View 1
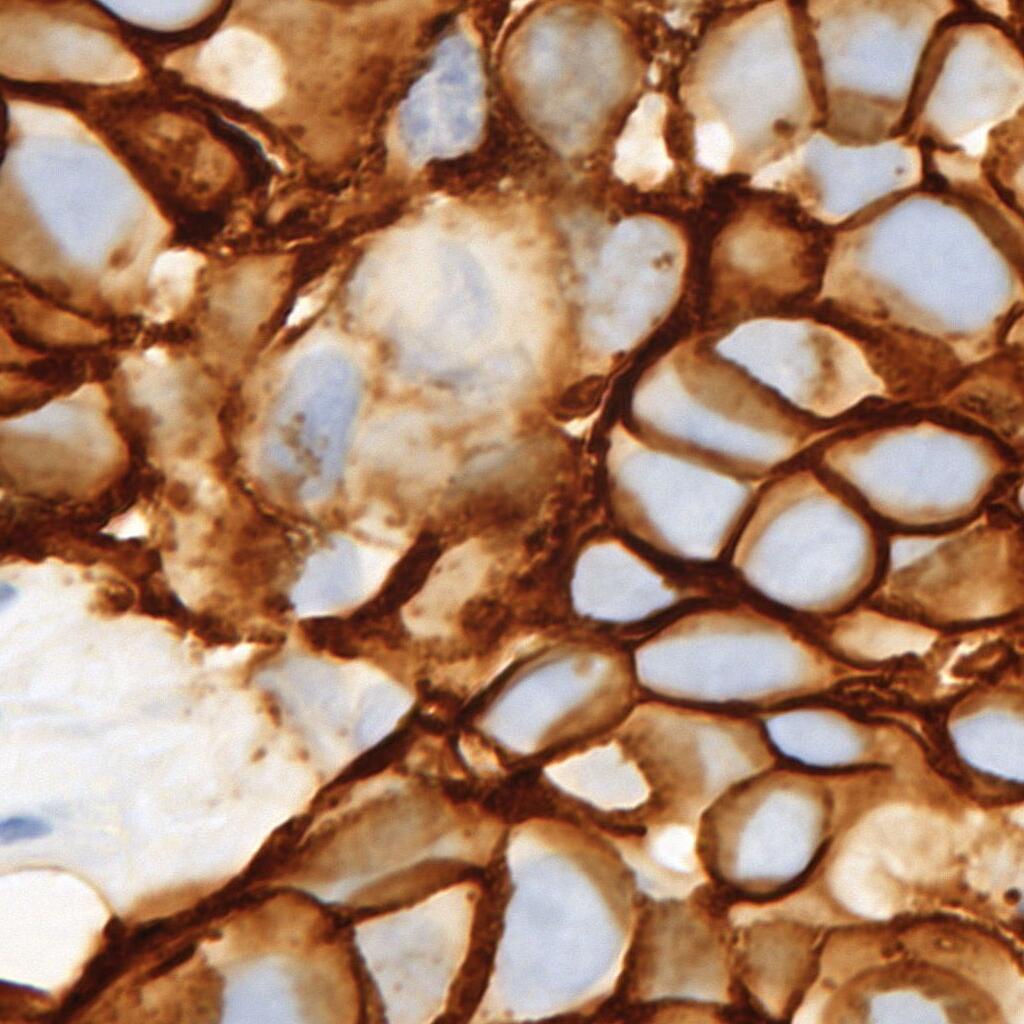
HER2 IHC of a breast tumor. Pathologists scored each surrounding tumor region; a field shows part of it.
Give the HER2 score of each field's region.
The region is positive for HER2 by immunohistochemistry (score 3+).
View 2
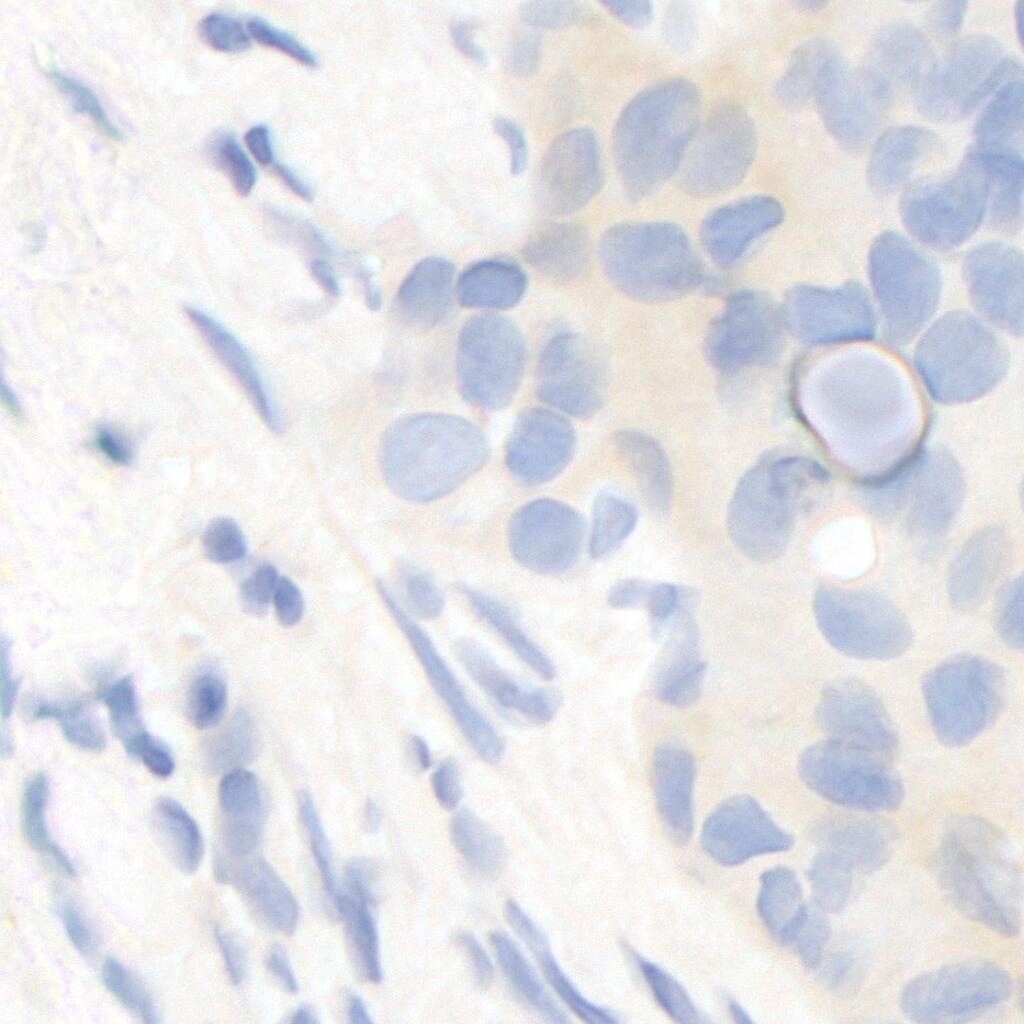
The region is negative for HER2 by immunohistochemistry (score 0).
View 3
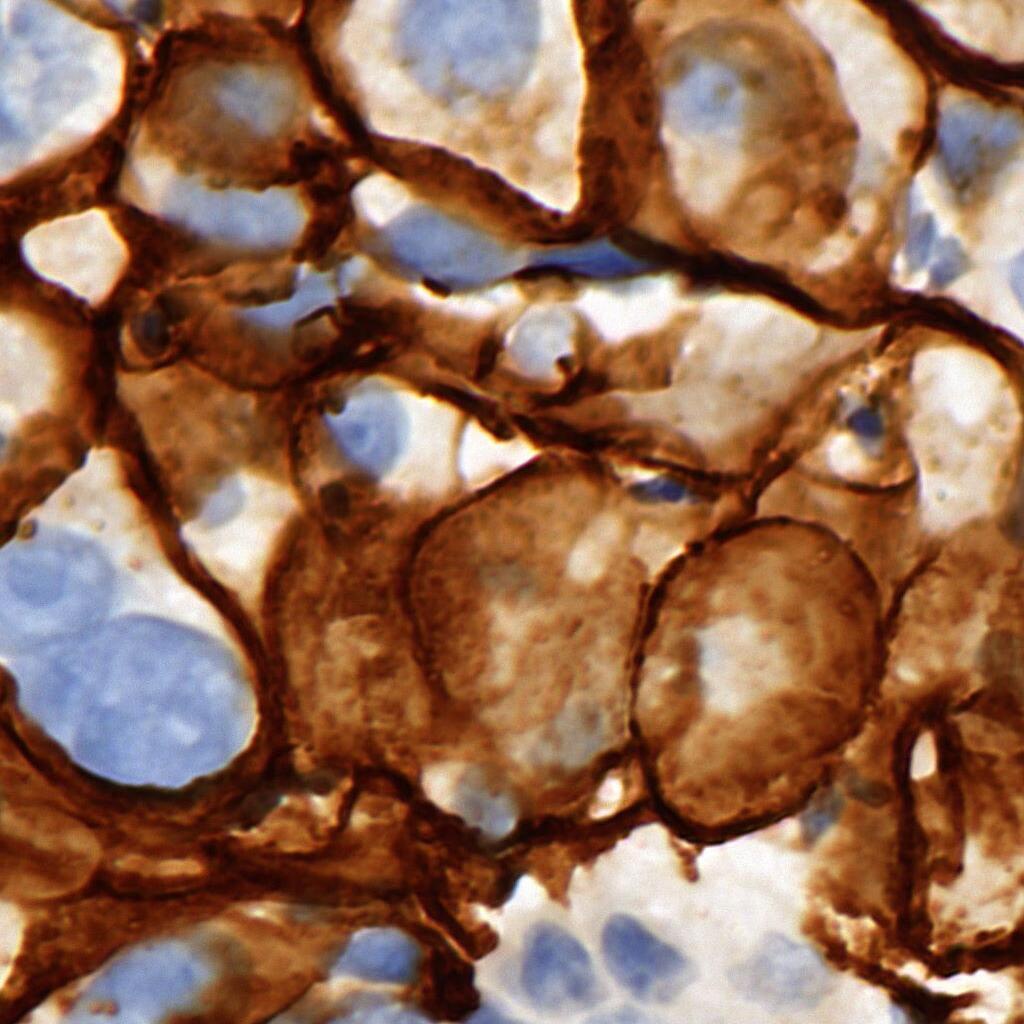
The region is positive for HER2 by immunohistochemistry (score 3+).
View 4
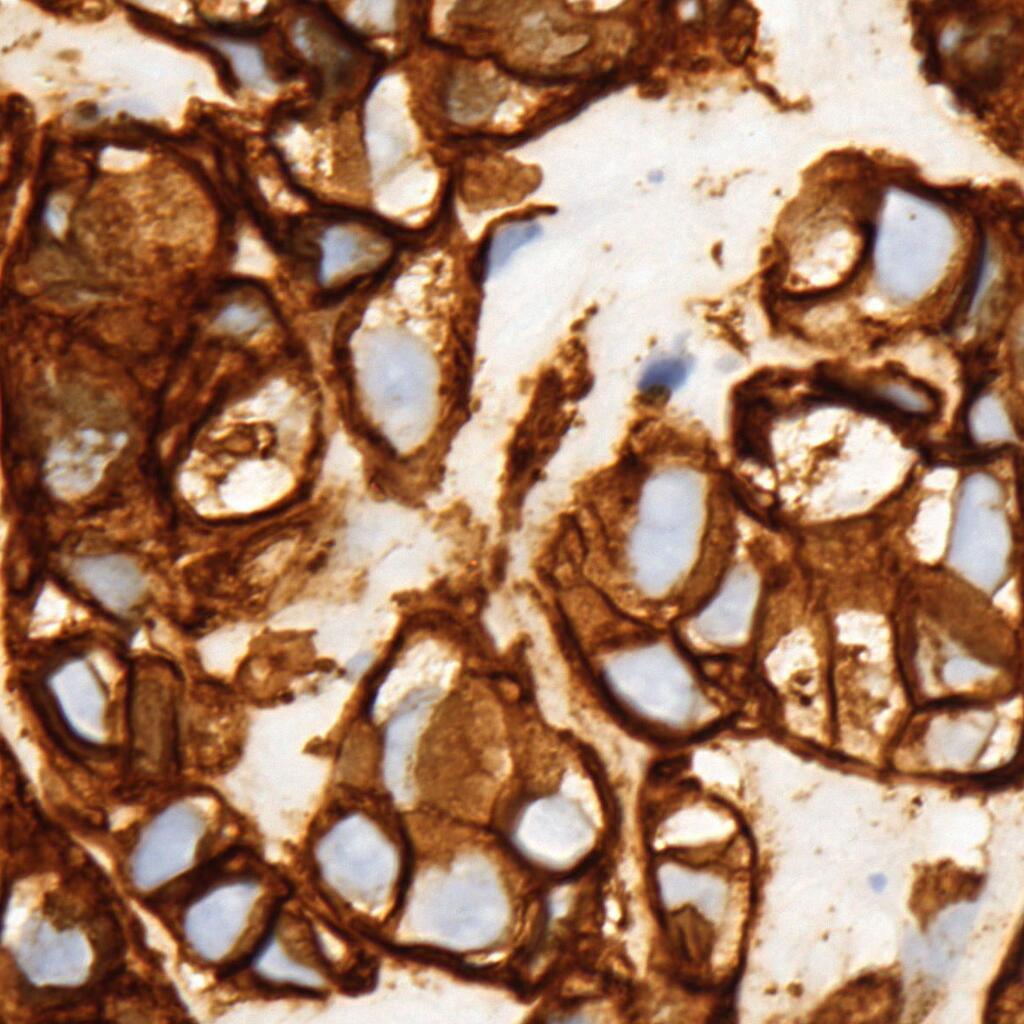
The region scores 3+, a score defined as intense, complete circumferential membrane staining in over 10% of tumor cells. The result is positive.